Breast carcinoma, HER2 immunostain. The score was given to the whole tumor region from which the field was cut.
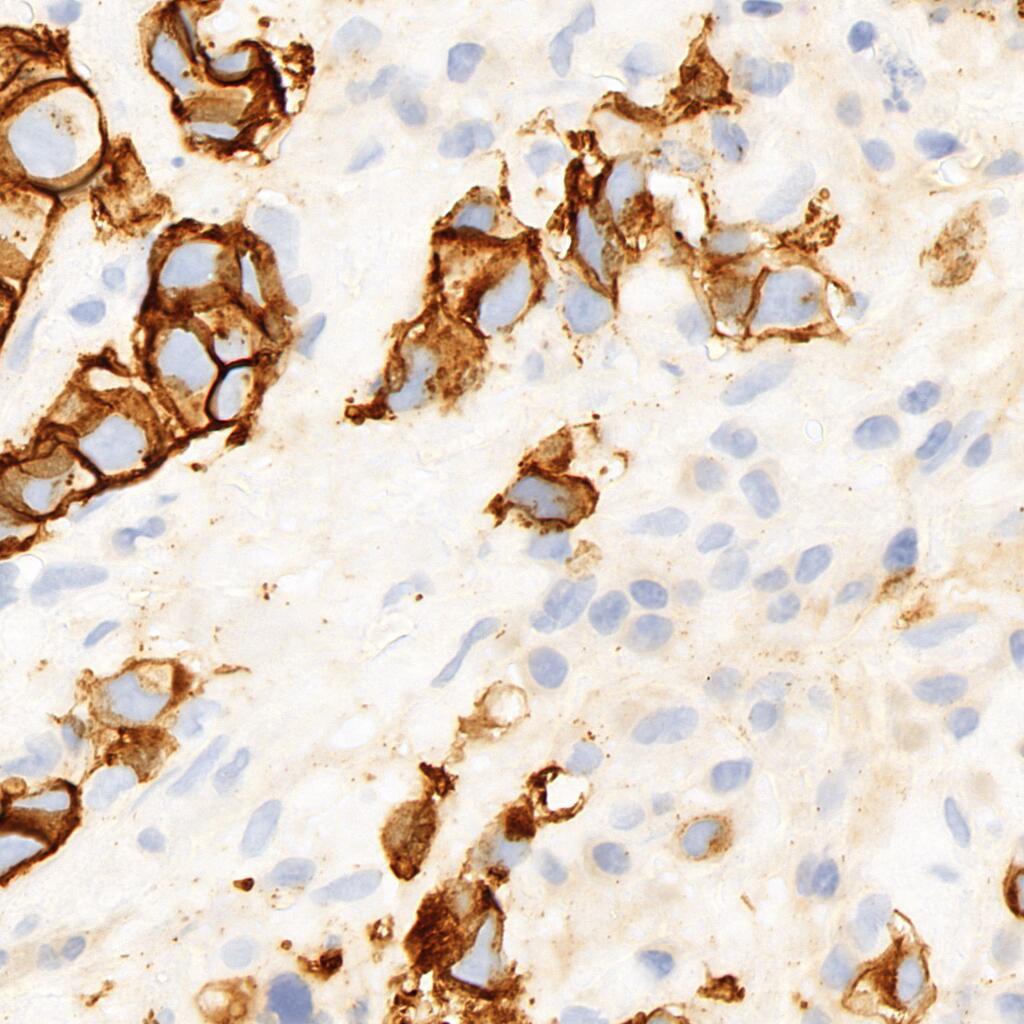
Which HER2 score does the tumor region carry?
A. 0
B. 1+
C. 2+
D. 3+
D. 3+